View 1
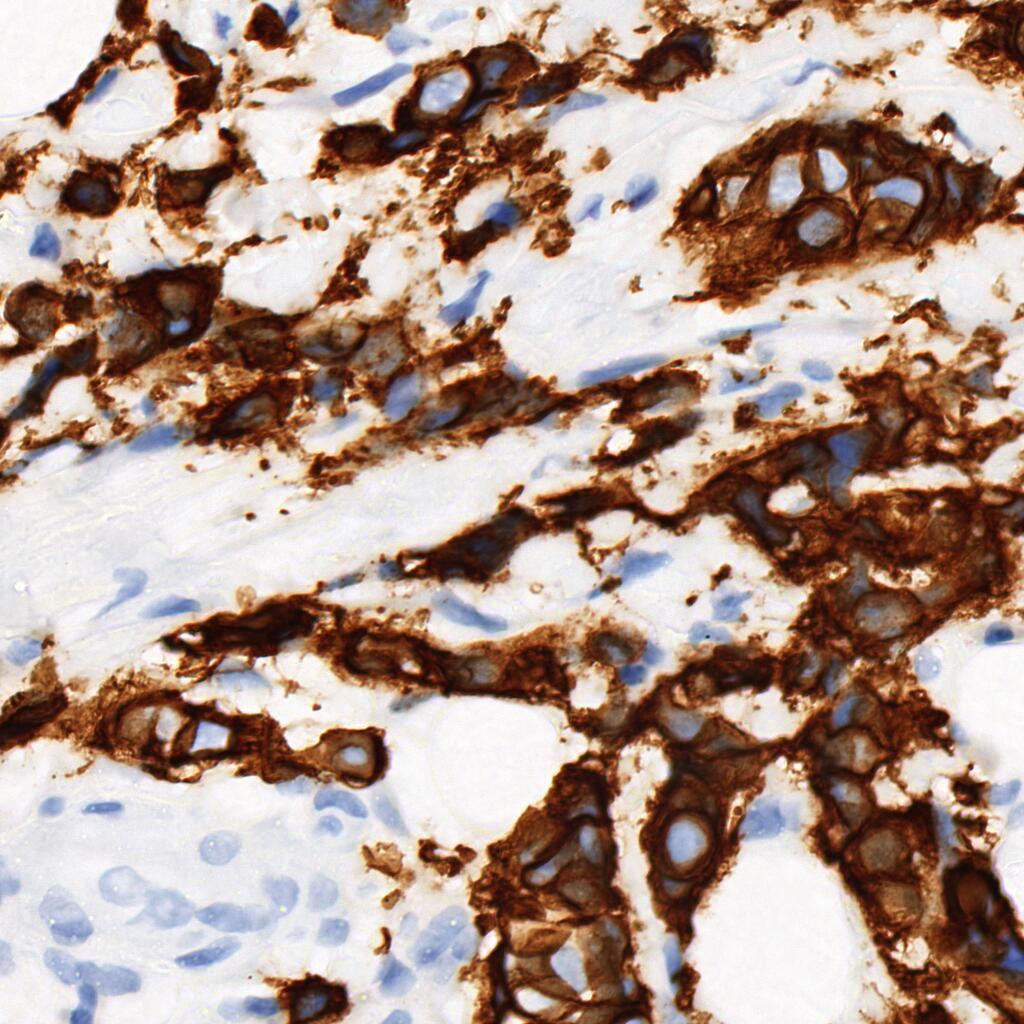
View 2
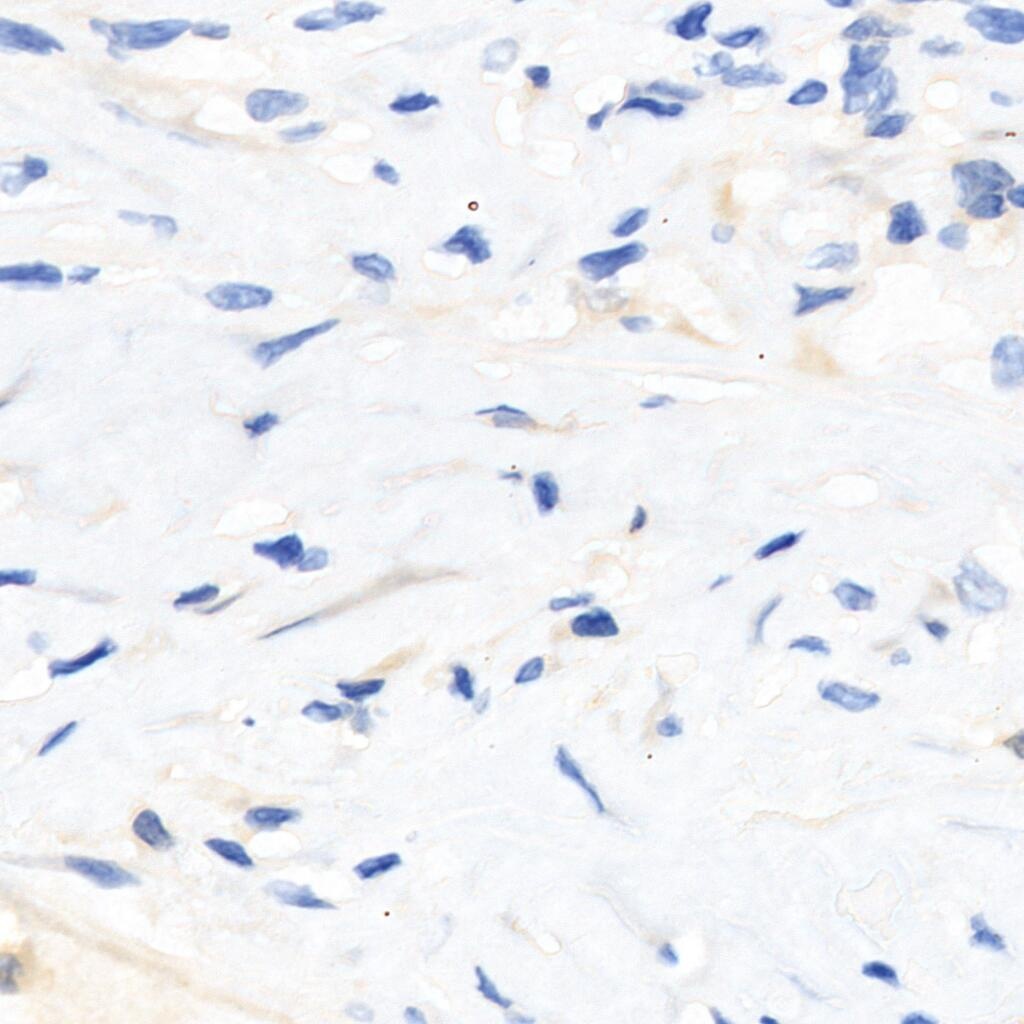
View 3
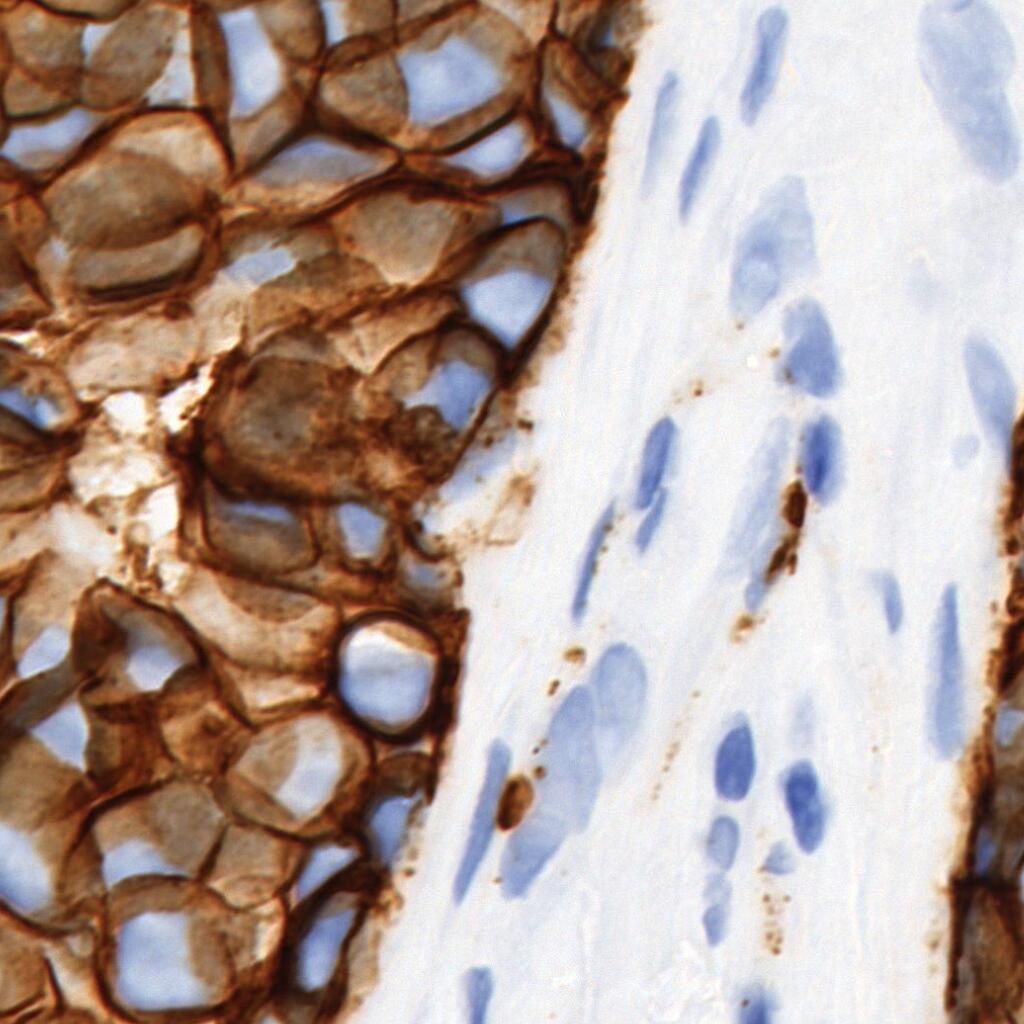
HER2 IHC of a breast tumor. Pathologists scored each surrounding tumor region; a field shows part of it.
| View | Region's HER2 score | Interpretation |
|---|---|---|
| 1 | 3+ | positive |
| 2 | 0 | negative |
| 3 | 3+ | positive |